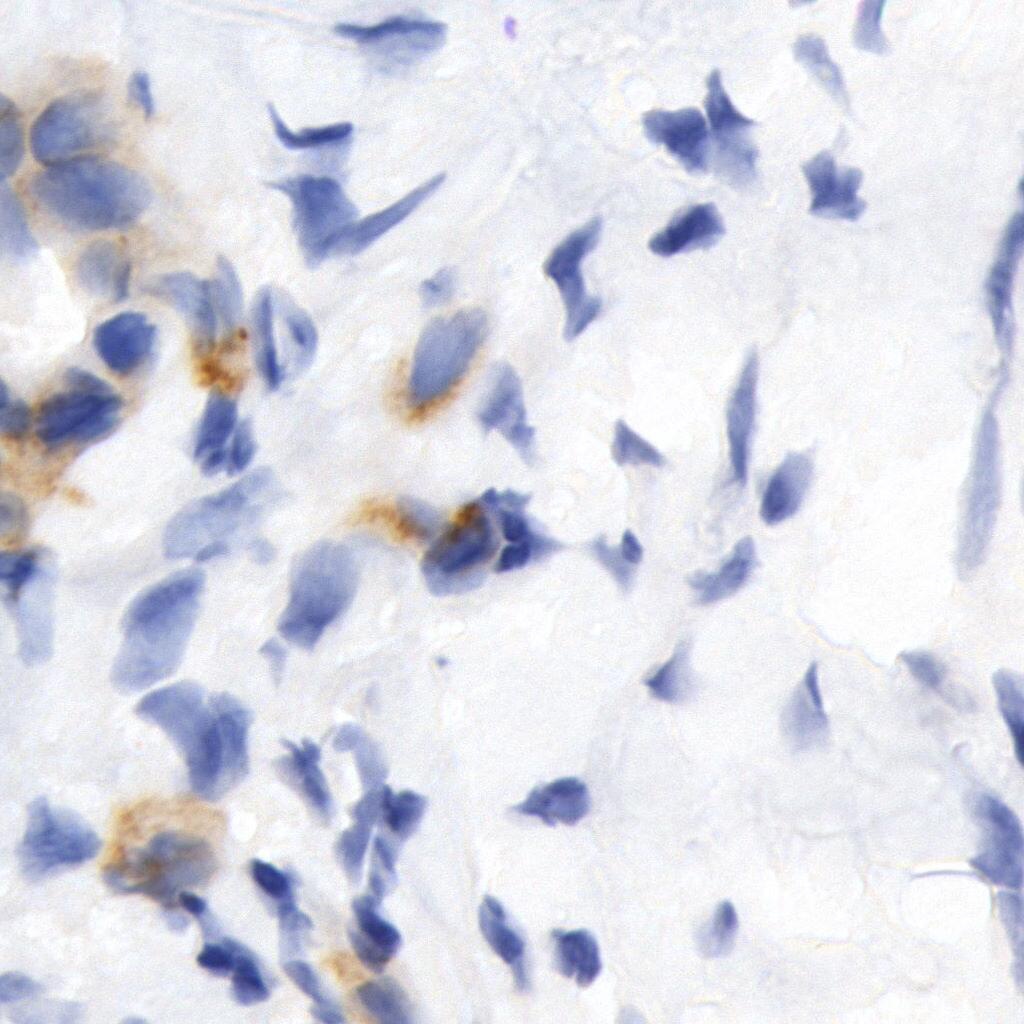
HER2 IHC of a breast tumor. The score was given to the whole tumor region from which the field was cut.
The region is negative for HER2 by immunohistochemistry (score 1+).